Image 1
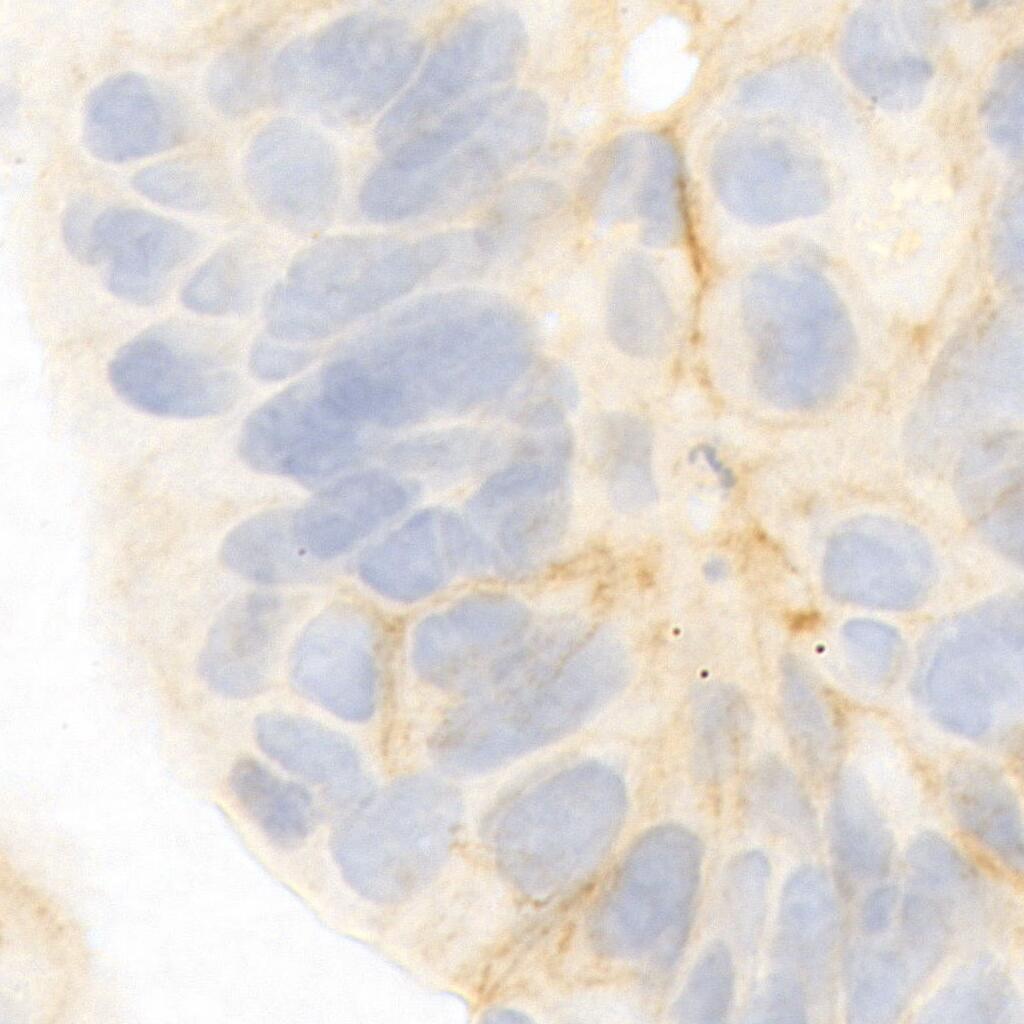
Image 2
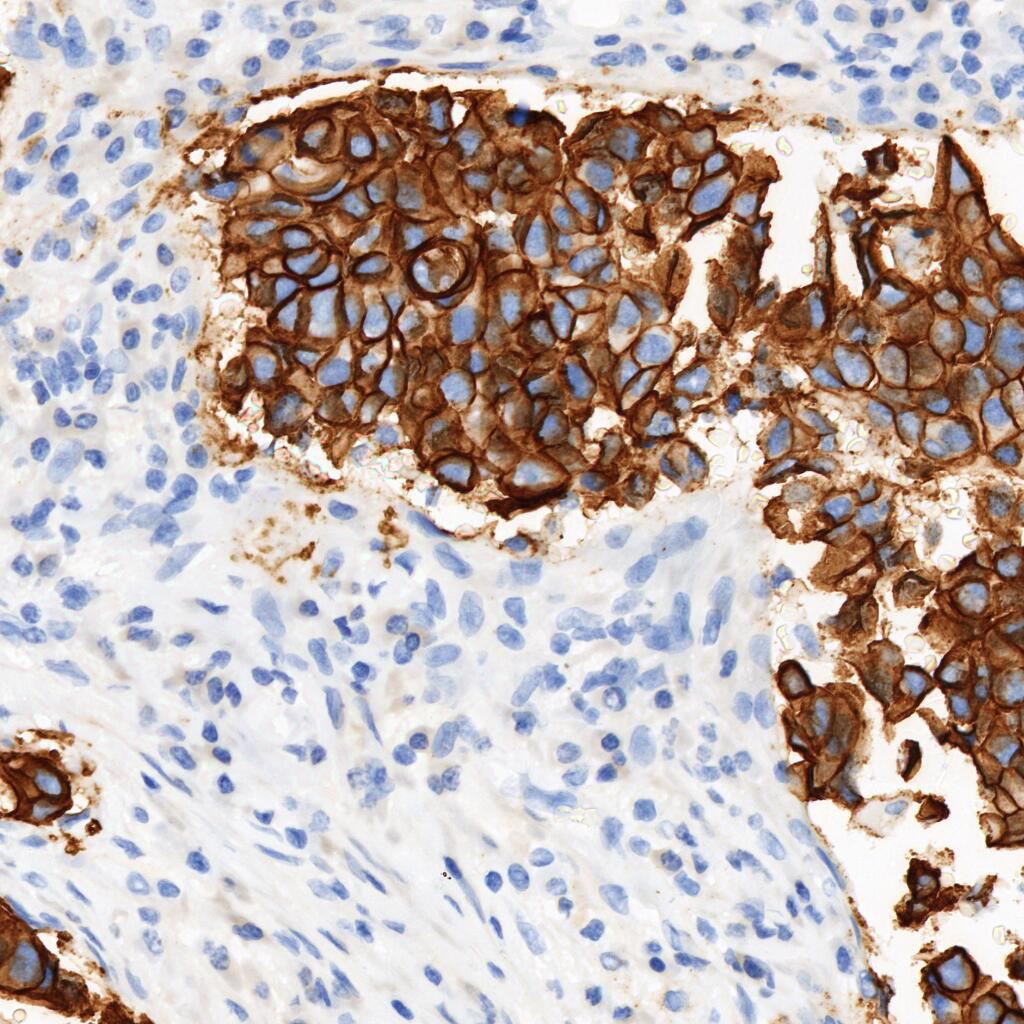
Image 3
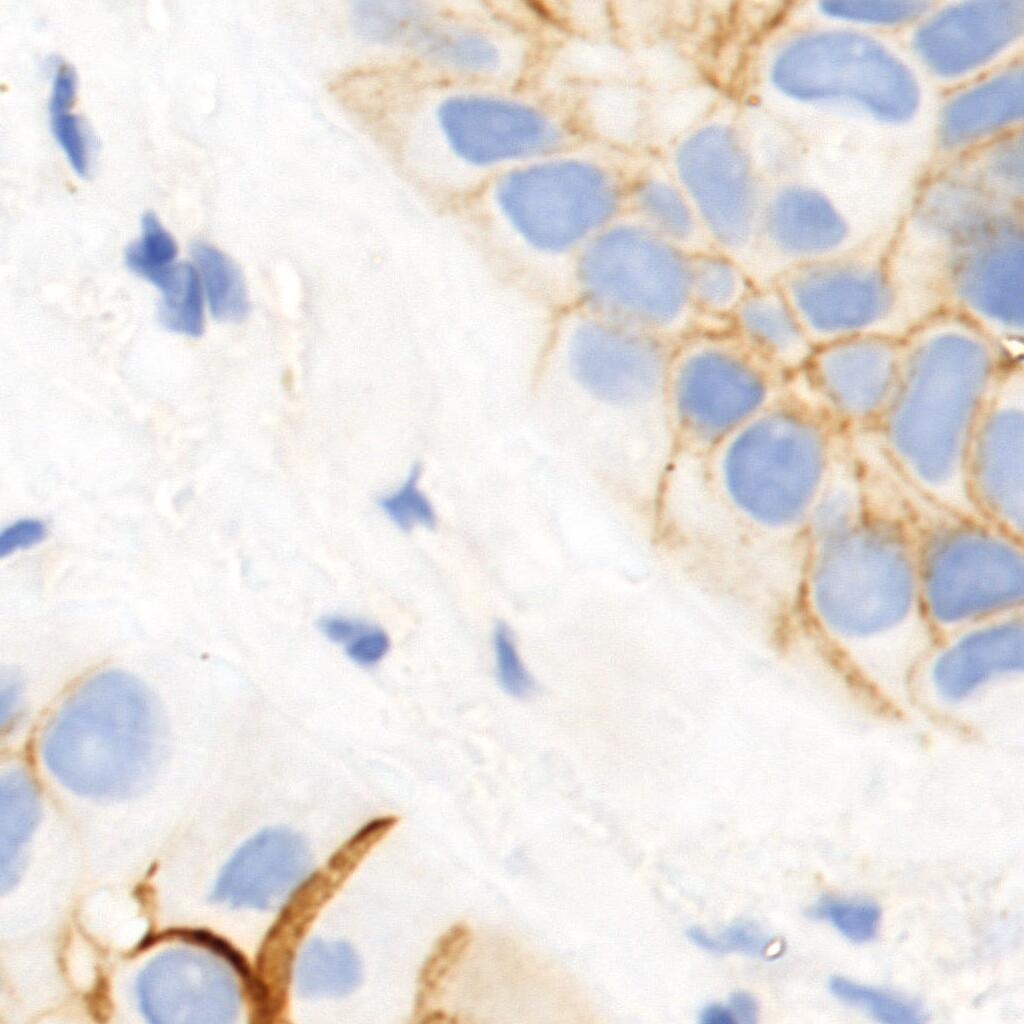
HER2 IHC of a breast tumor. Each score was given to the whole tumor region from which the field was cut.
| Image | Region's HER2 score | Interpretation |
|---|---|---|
| 1 | 1+ | negative |
| 2 | 3+ | positive |
| 3 | 2+ | equivocal |